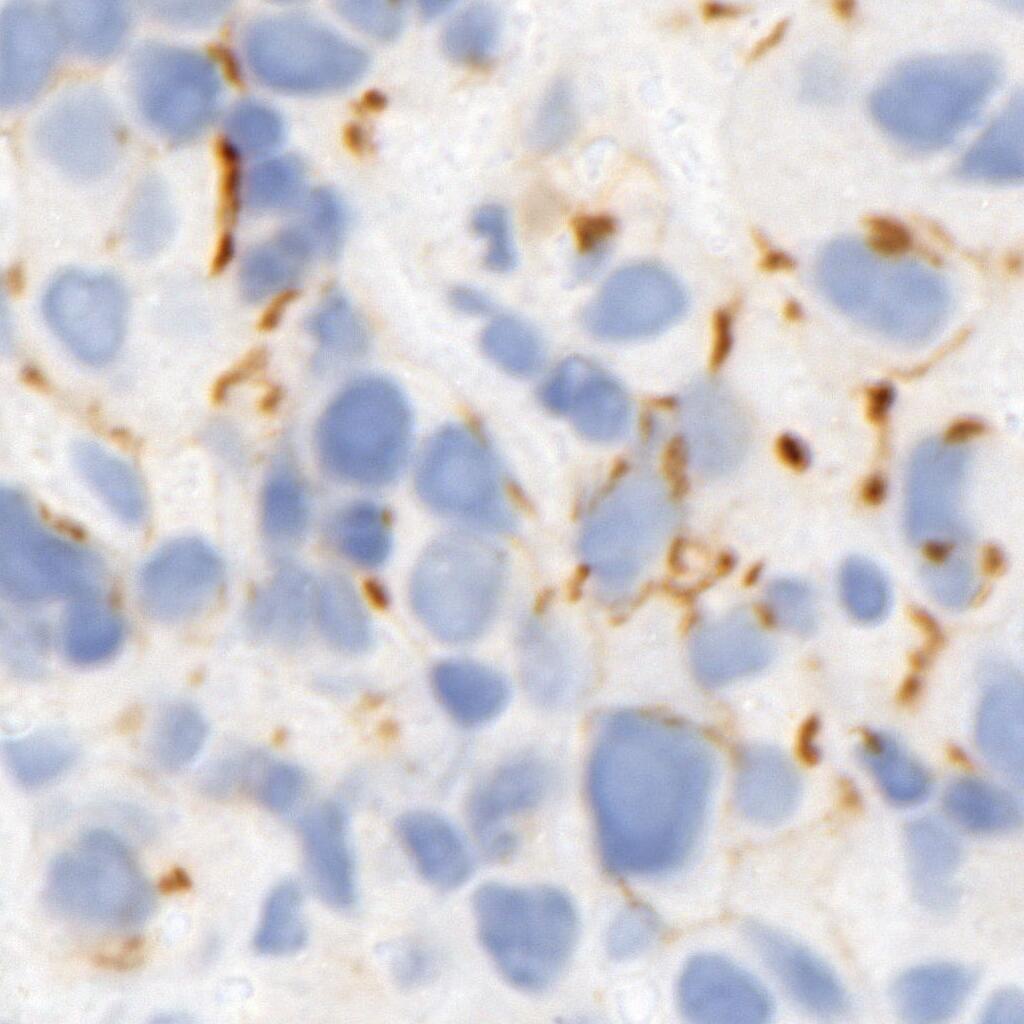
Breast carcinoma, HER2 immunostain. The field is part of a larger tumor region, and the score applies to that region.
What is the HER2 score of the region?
The region is negative for HER2 by immunohistochemistry (score 1+).